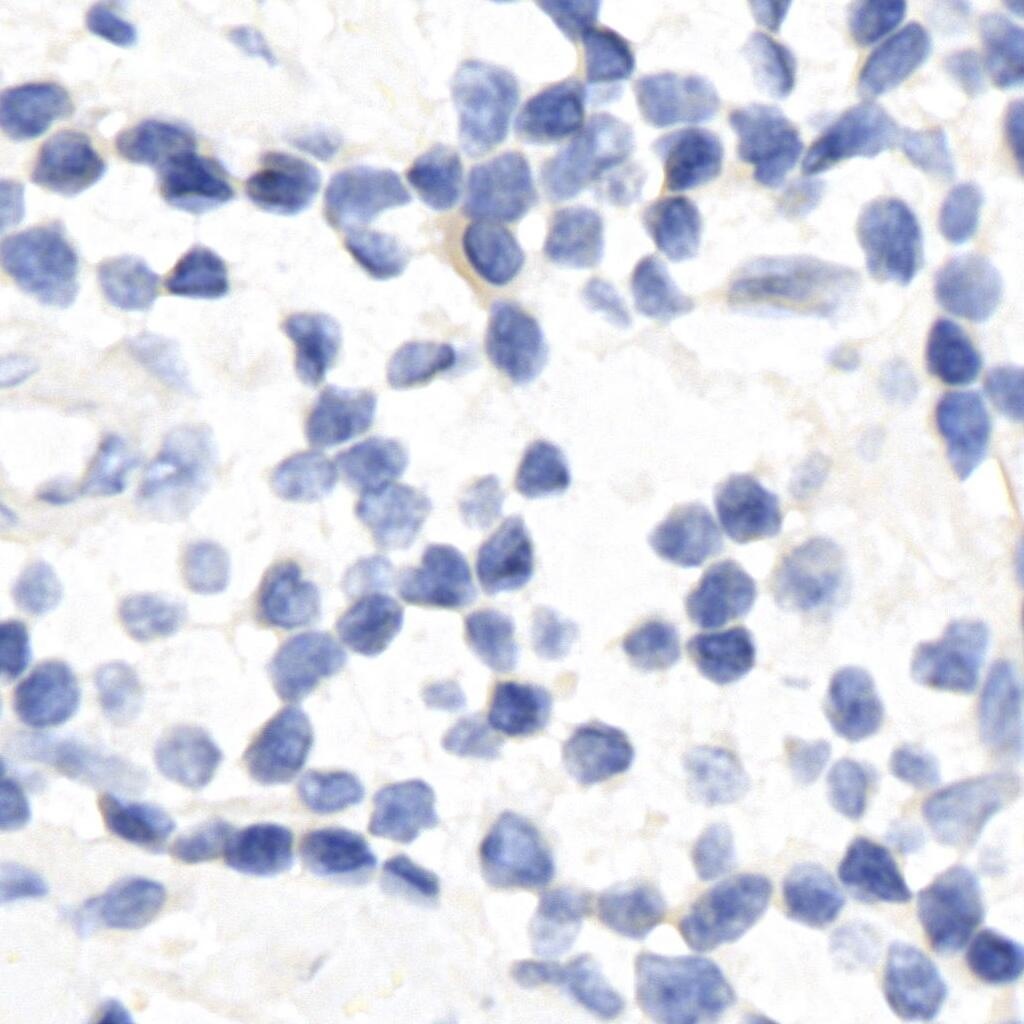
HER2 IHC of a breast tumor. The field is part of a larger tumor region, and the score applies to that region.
The region scores 0, which is negative.